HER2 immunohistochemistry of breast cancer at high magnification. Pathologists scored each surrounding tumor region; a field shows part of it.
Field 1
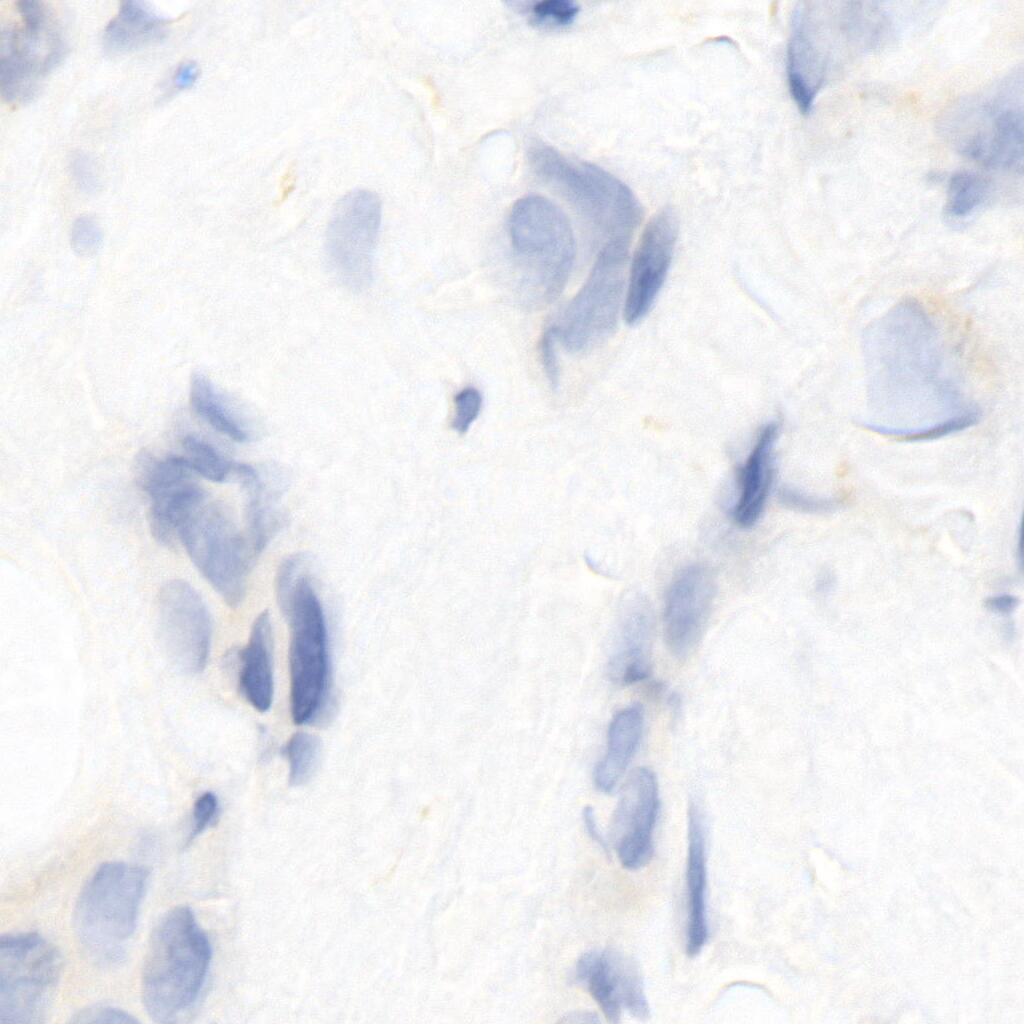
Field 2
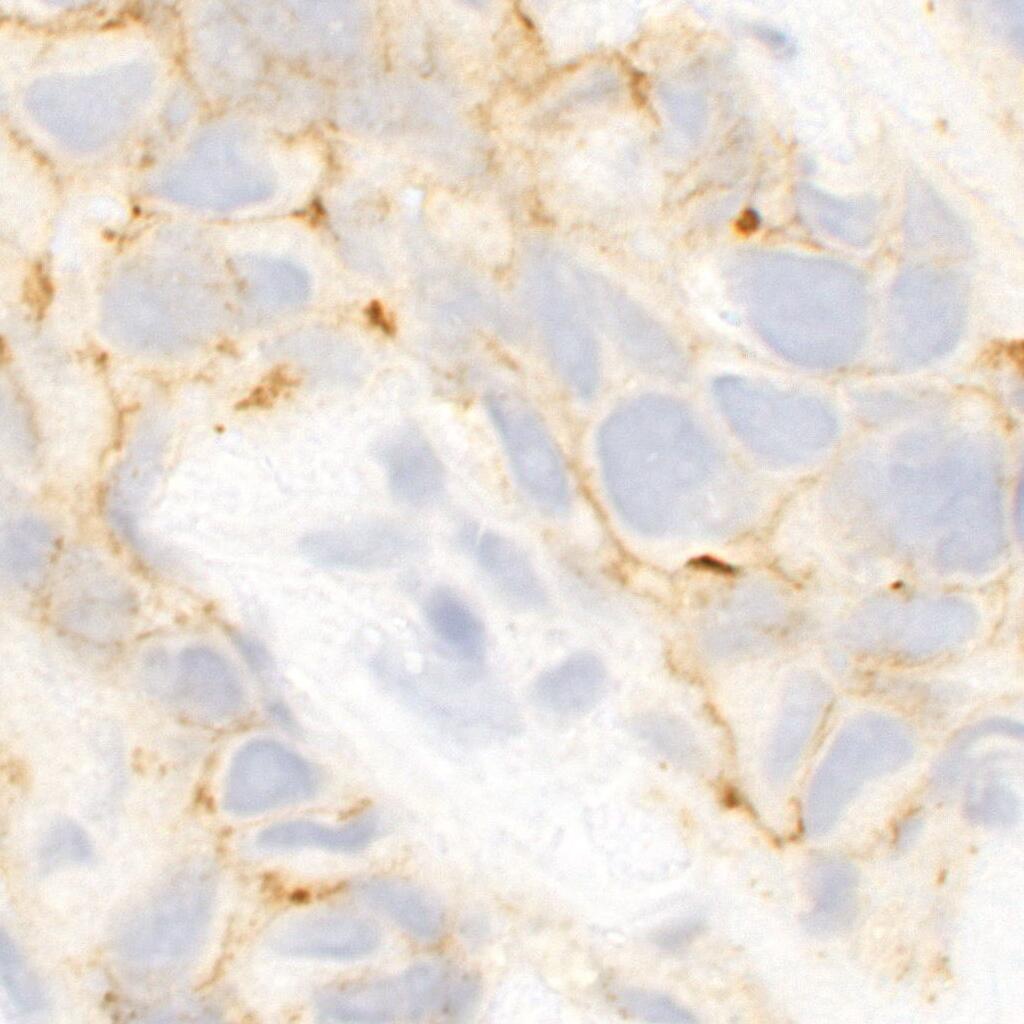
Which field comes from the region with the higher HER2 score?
The region of Field 2 (1+) scores higher than the region of Field 1 (0).
Field 1: negative.
Field 2: negative.